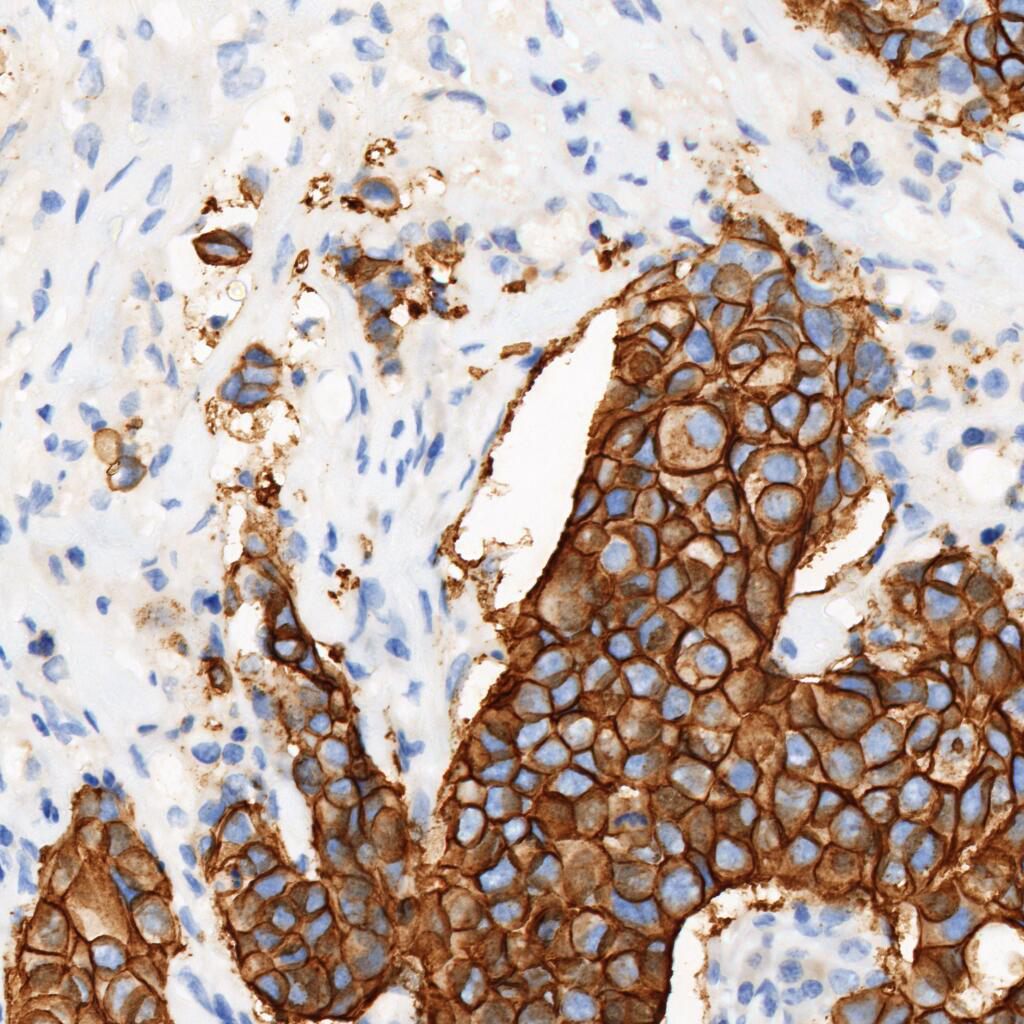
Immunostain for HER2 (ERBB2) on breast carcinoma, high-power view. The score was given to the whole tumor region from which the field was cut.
HER2 score of the region: 3+
Interpretation: positive